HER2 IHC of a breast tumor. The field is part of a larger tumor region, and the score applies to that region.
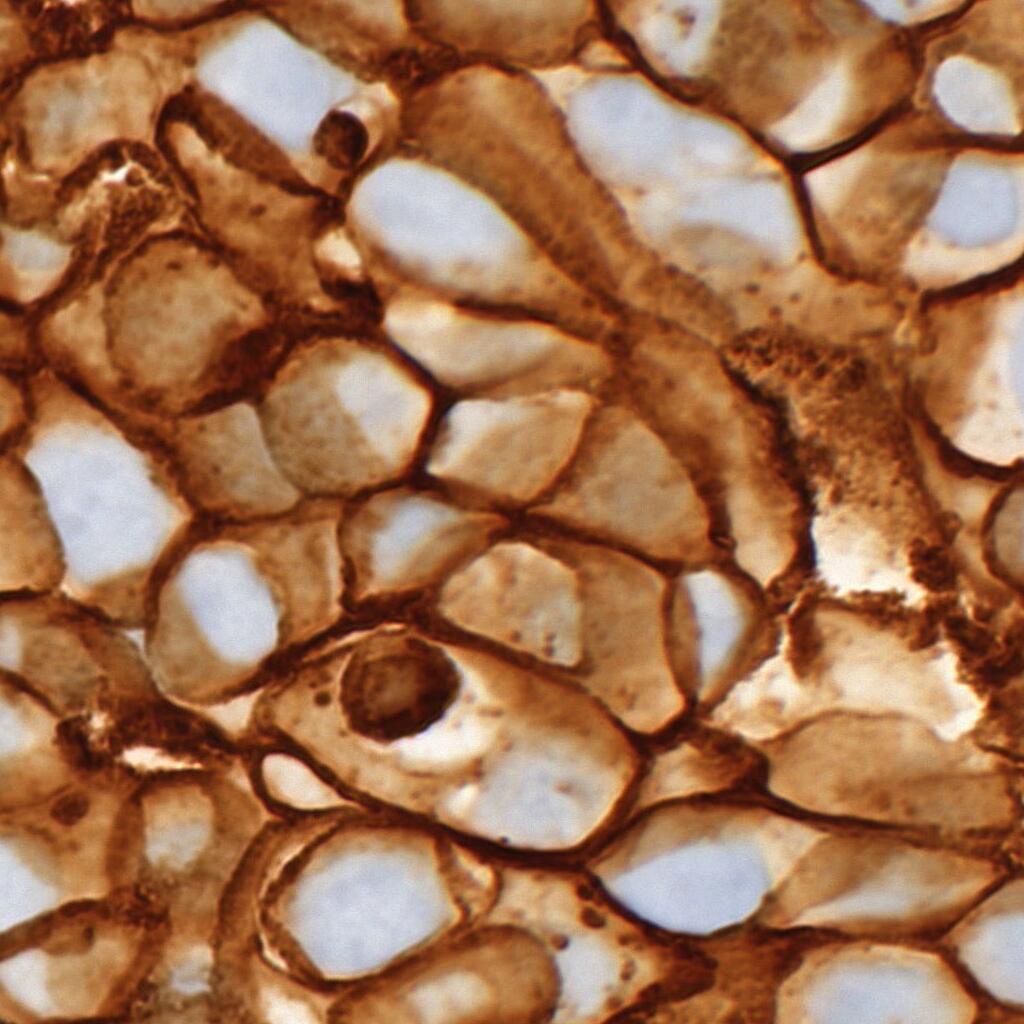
The region is positive for HER2 by immunohistochemistry (score 3+).